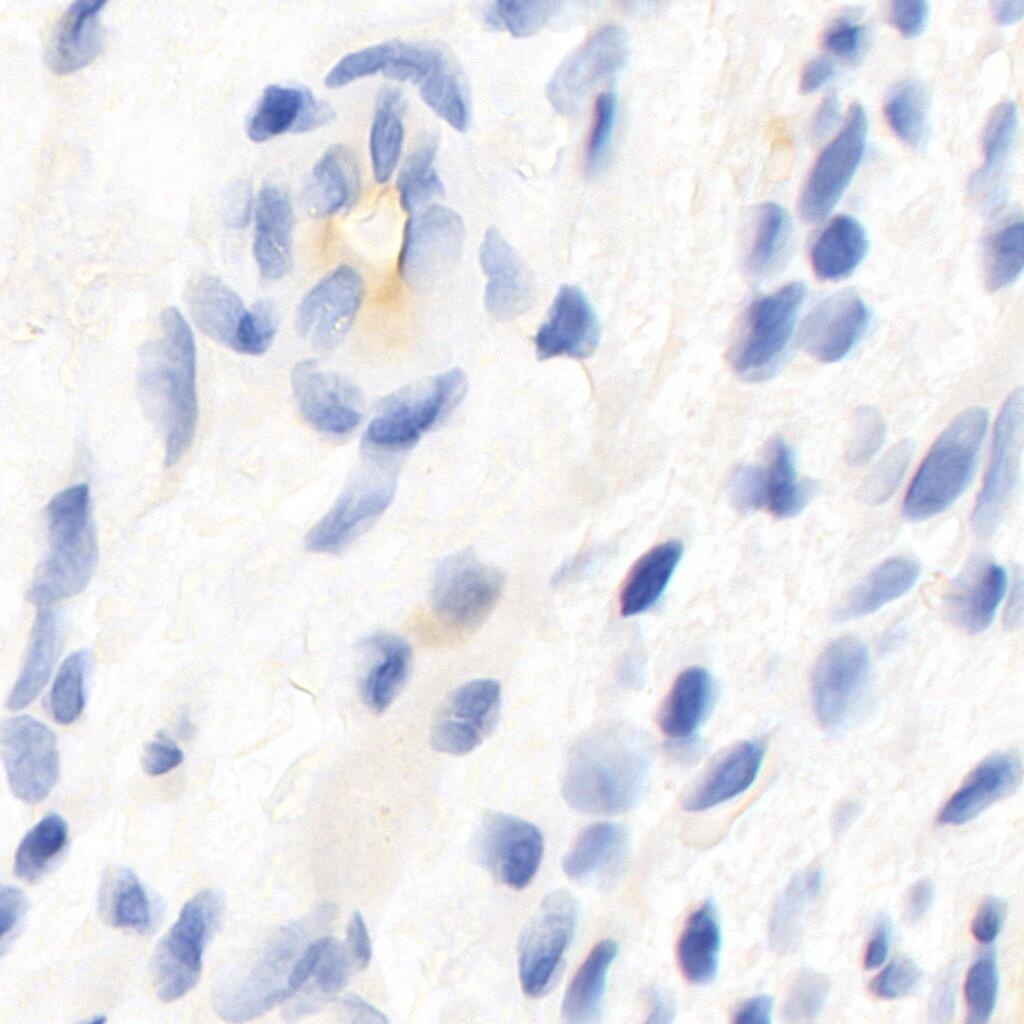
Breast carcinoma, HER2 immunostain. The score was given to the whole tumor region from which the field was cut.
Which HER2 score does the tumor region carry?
The region is negative for HER2 by immunohistochemistry (score 0).